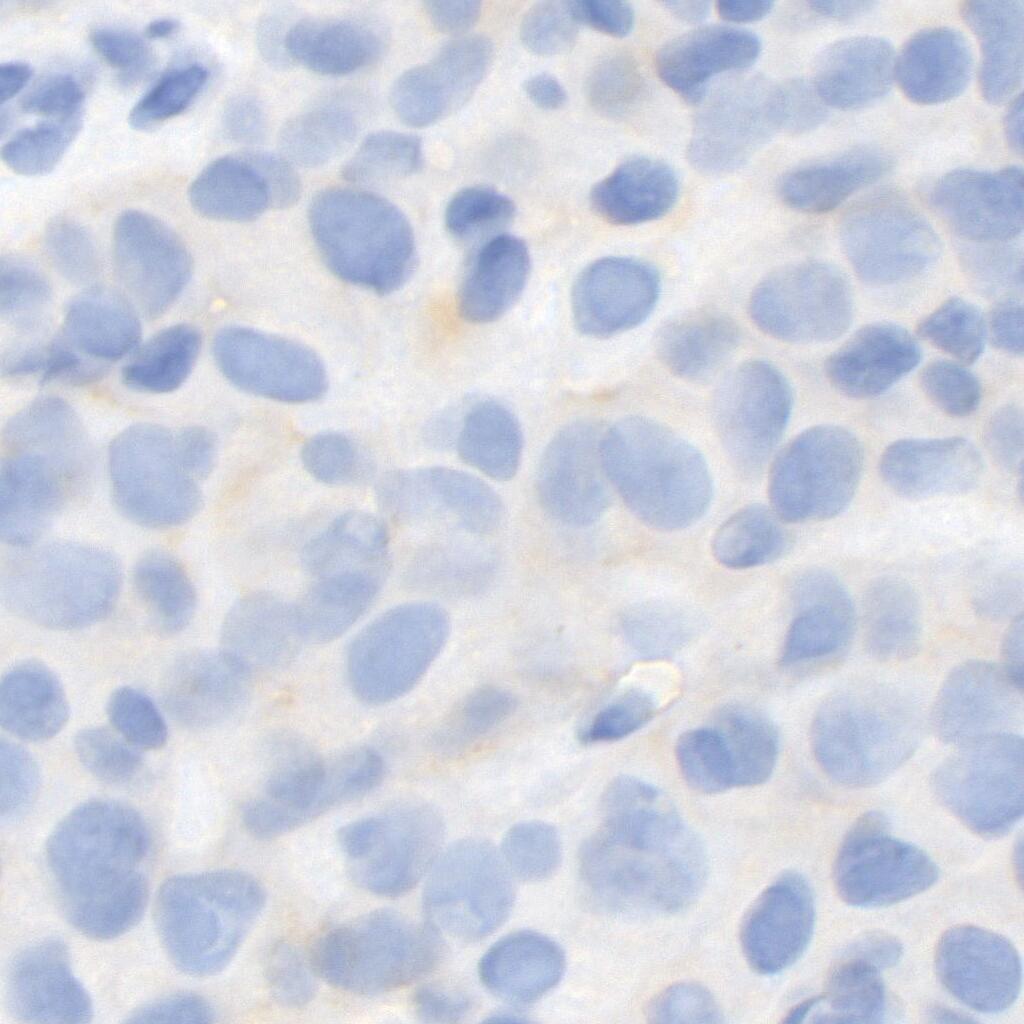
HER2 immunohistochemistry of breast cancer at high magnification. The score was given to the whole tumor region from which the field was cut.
{"region_her2_score": "0", "interpretation": "negative"}